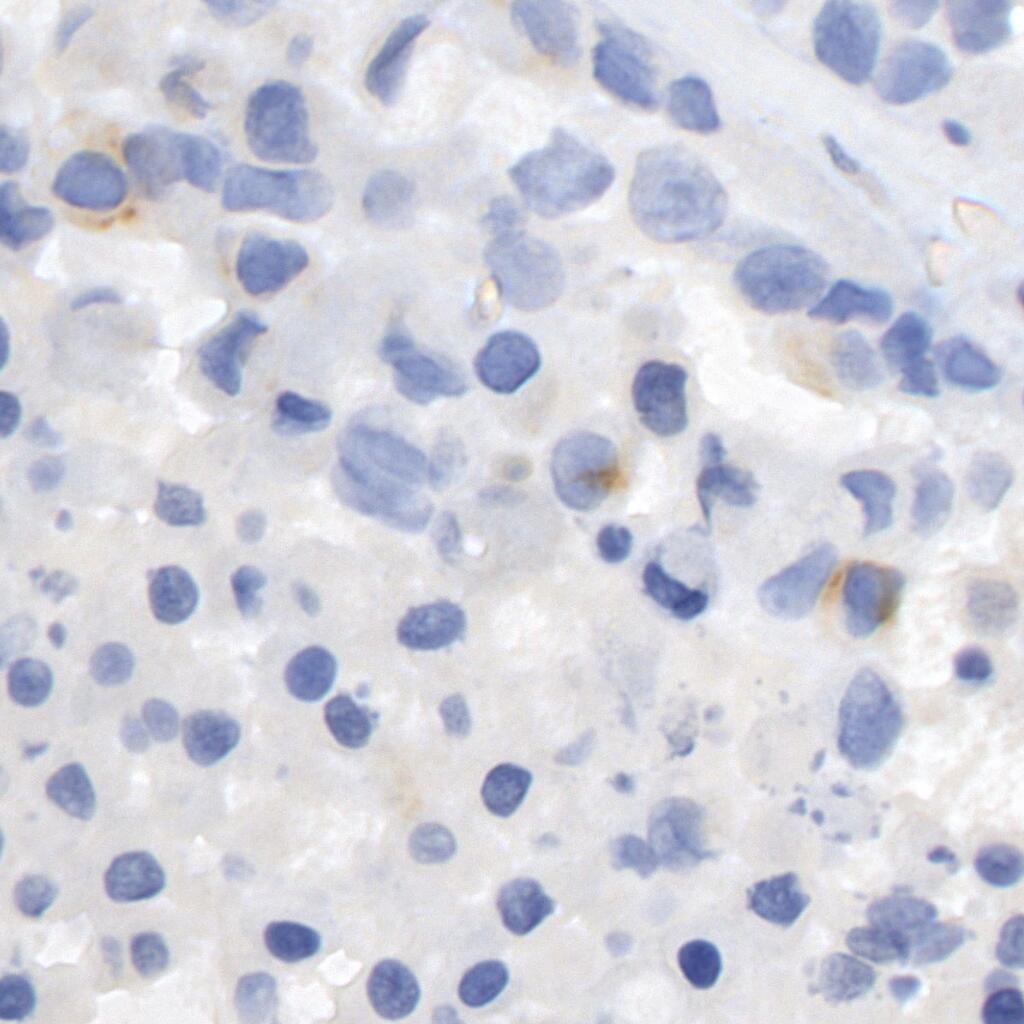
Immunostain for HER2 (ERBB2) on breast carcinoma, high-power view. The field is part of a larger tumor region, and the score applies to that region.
HER2 score of the region: 0, negative.